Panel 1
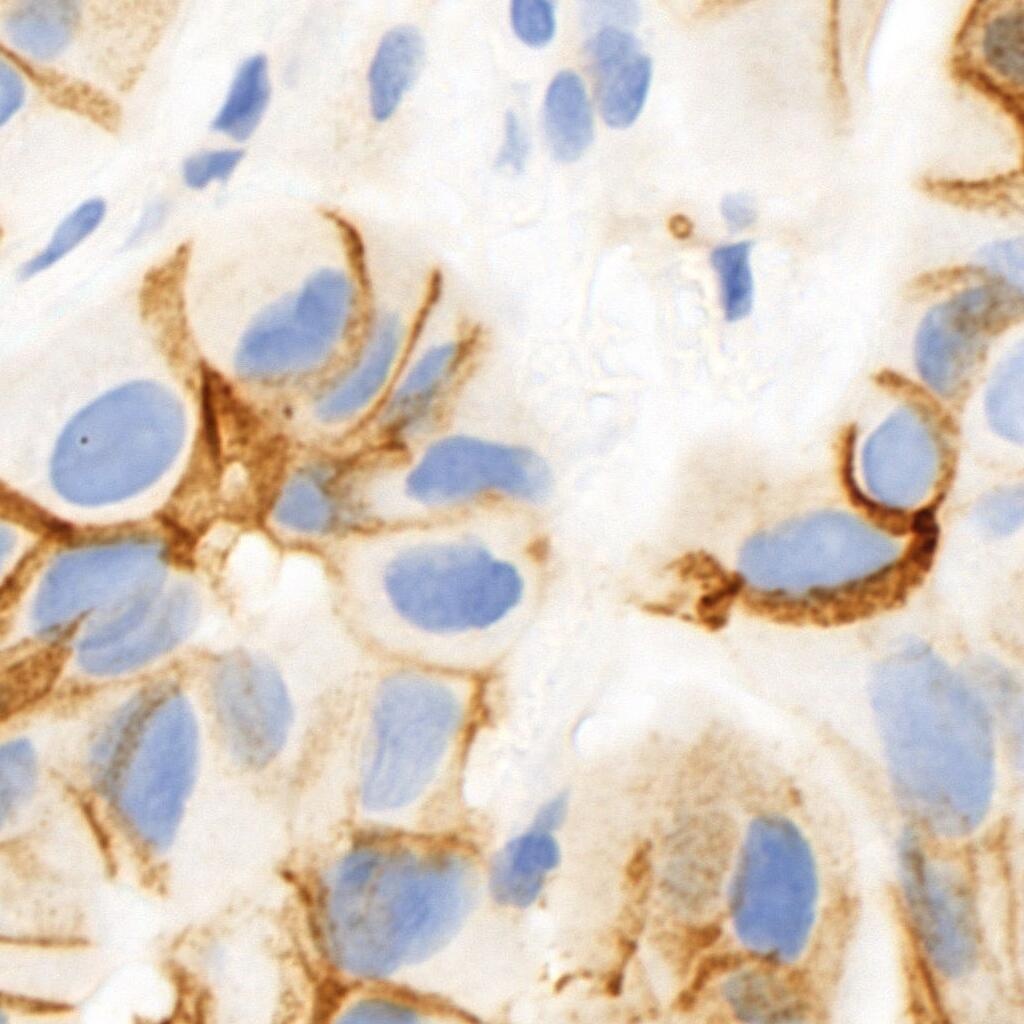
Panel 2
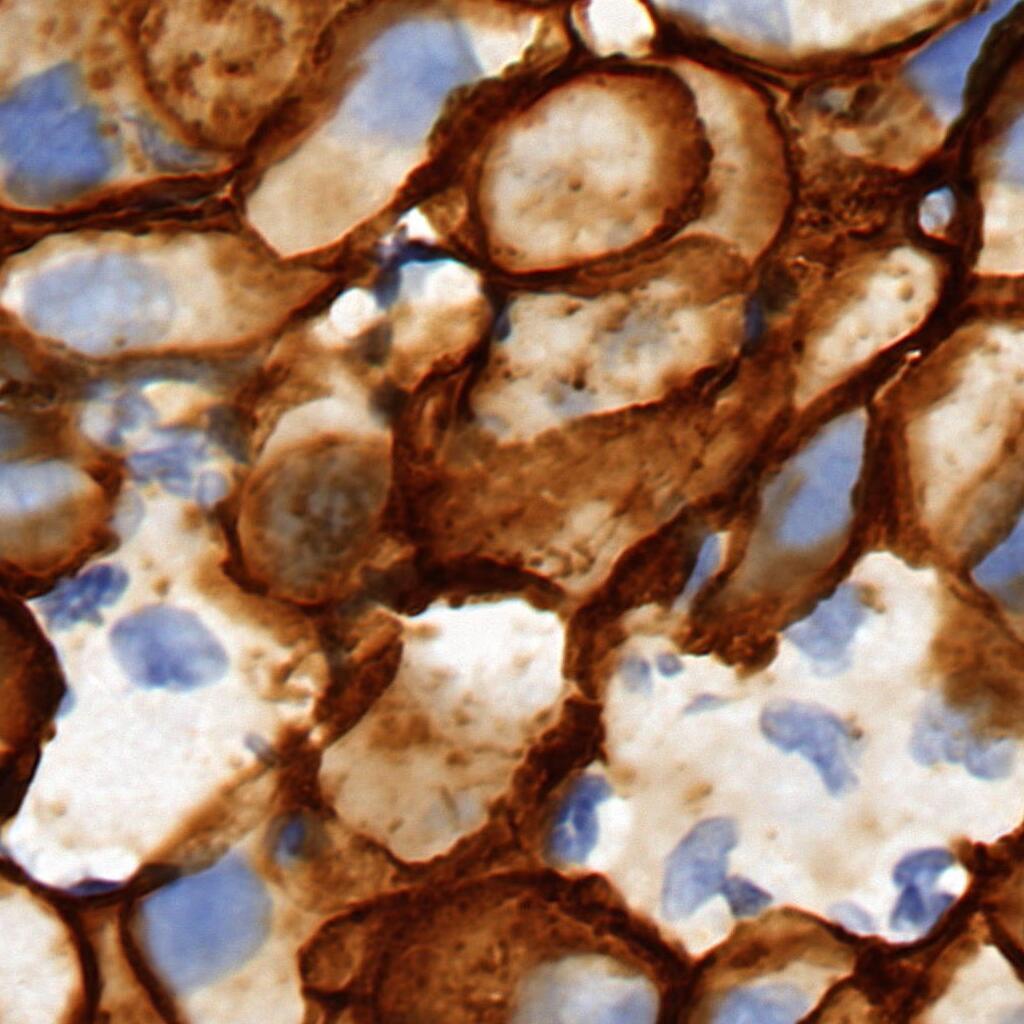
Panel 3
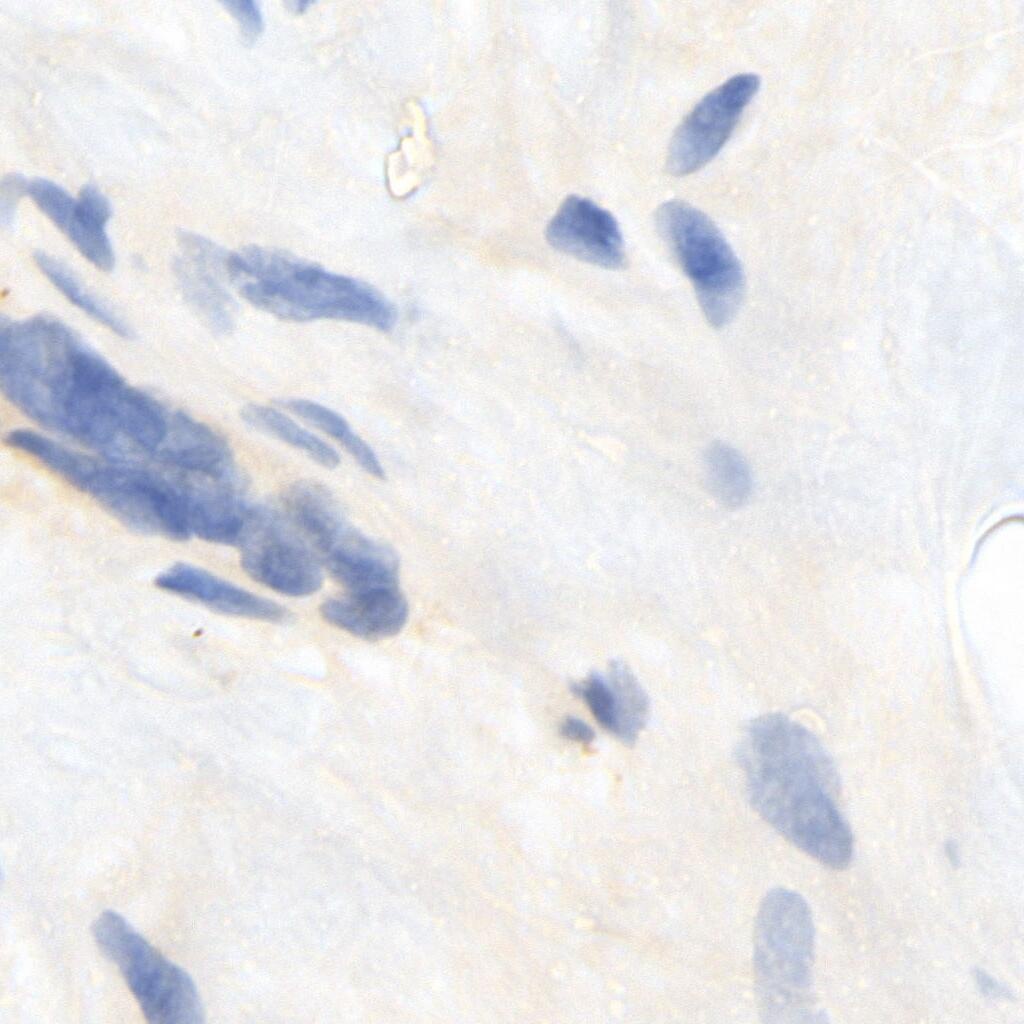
HER2 IHC of a breast tumor.
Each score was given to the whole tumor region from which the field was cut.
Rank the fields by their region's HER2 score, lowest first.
Panel 3 (0), Panel 1 (2+), Panel 2 (3+).
Panel 1: equivocal.
Panel 2: positive.
Panel 3: negative.